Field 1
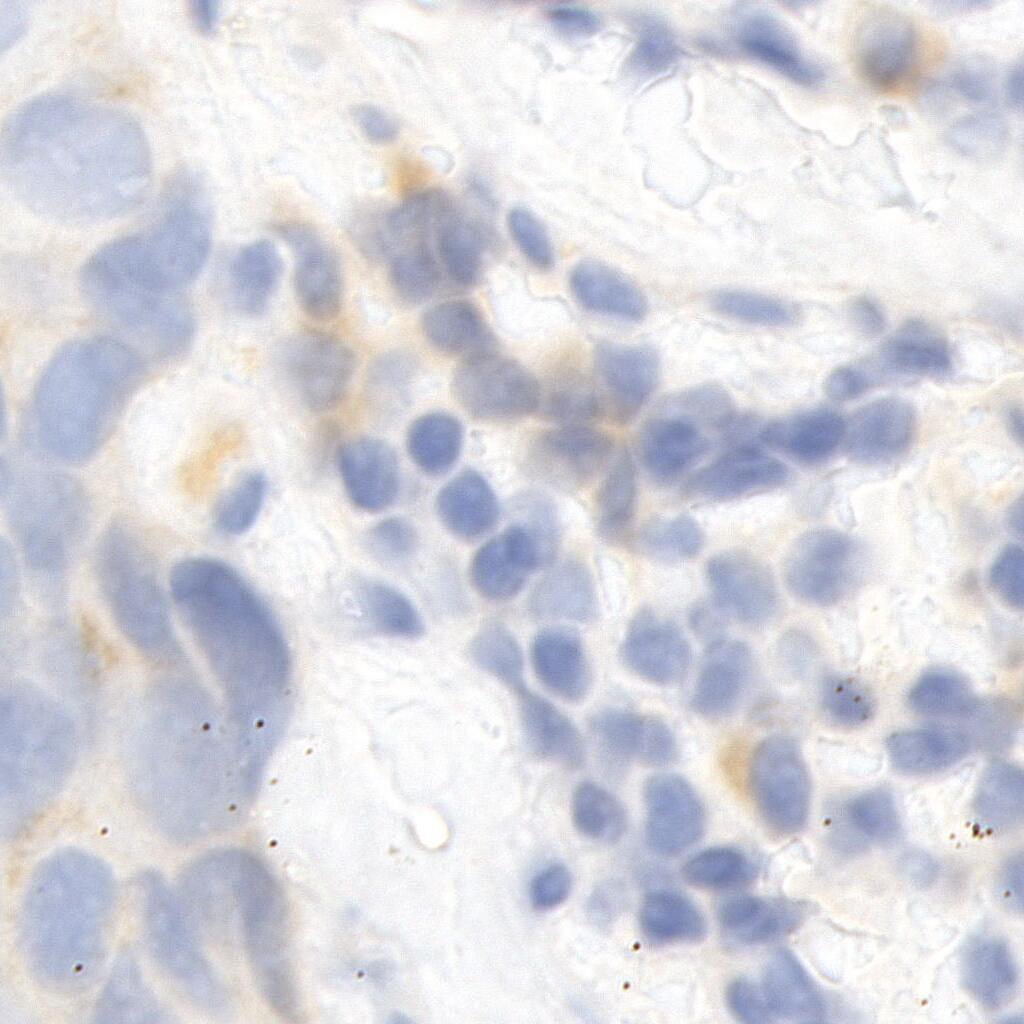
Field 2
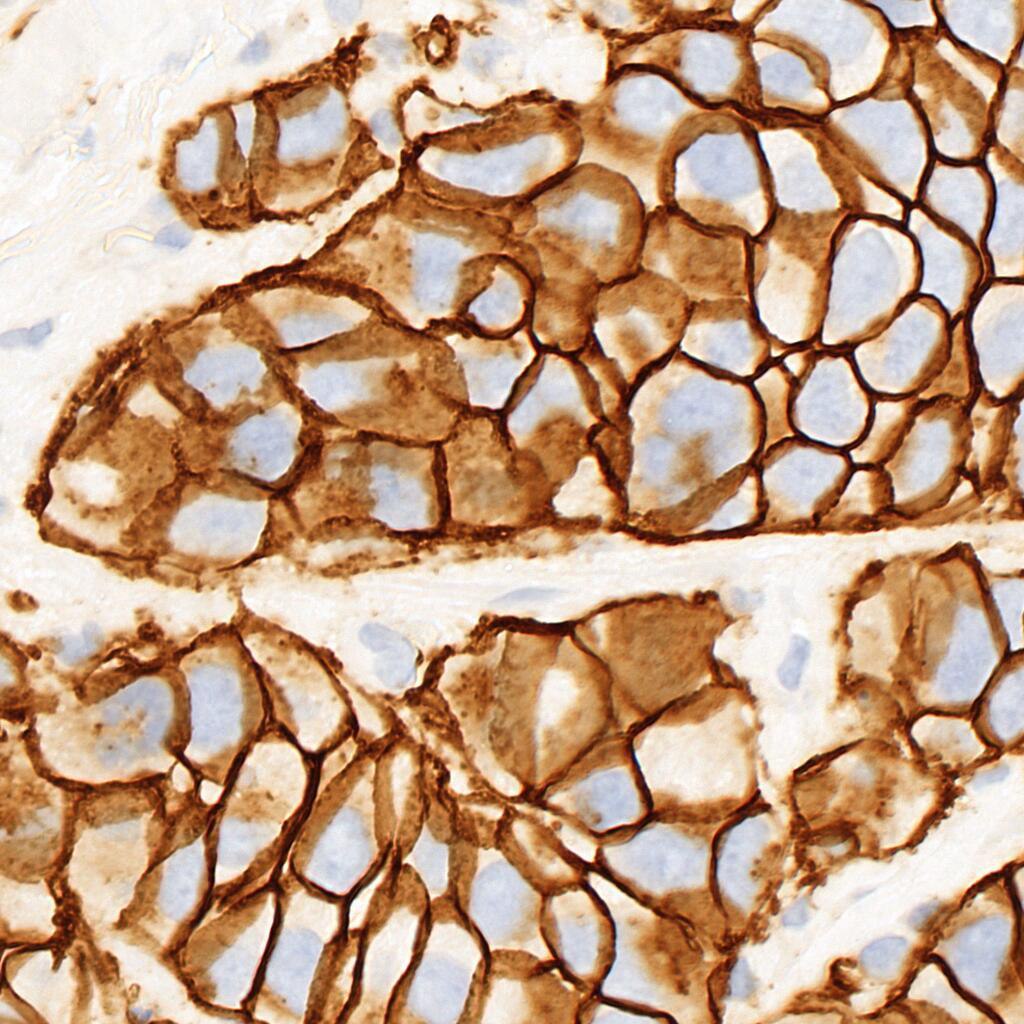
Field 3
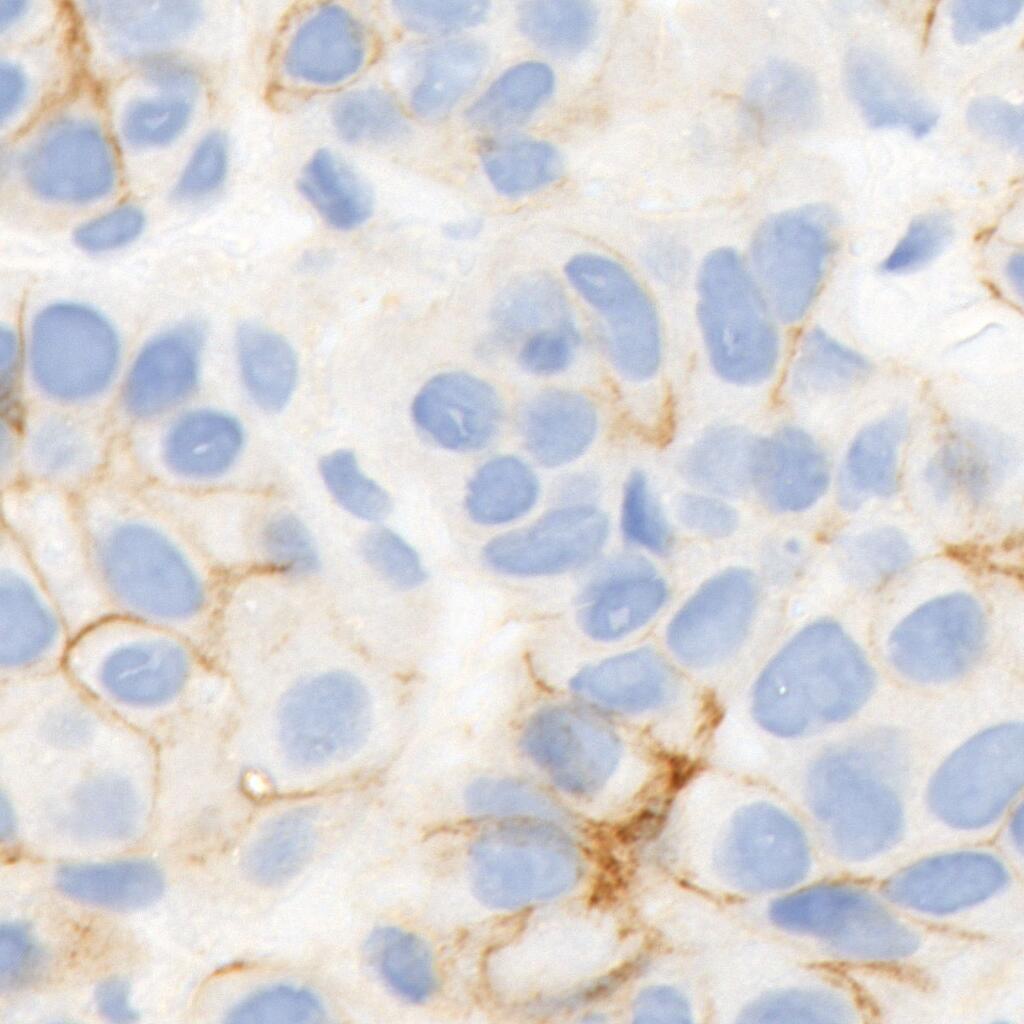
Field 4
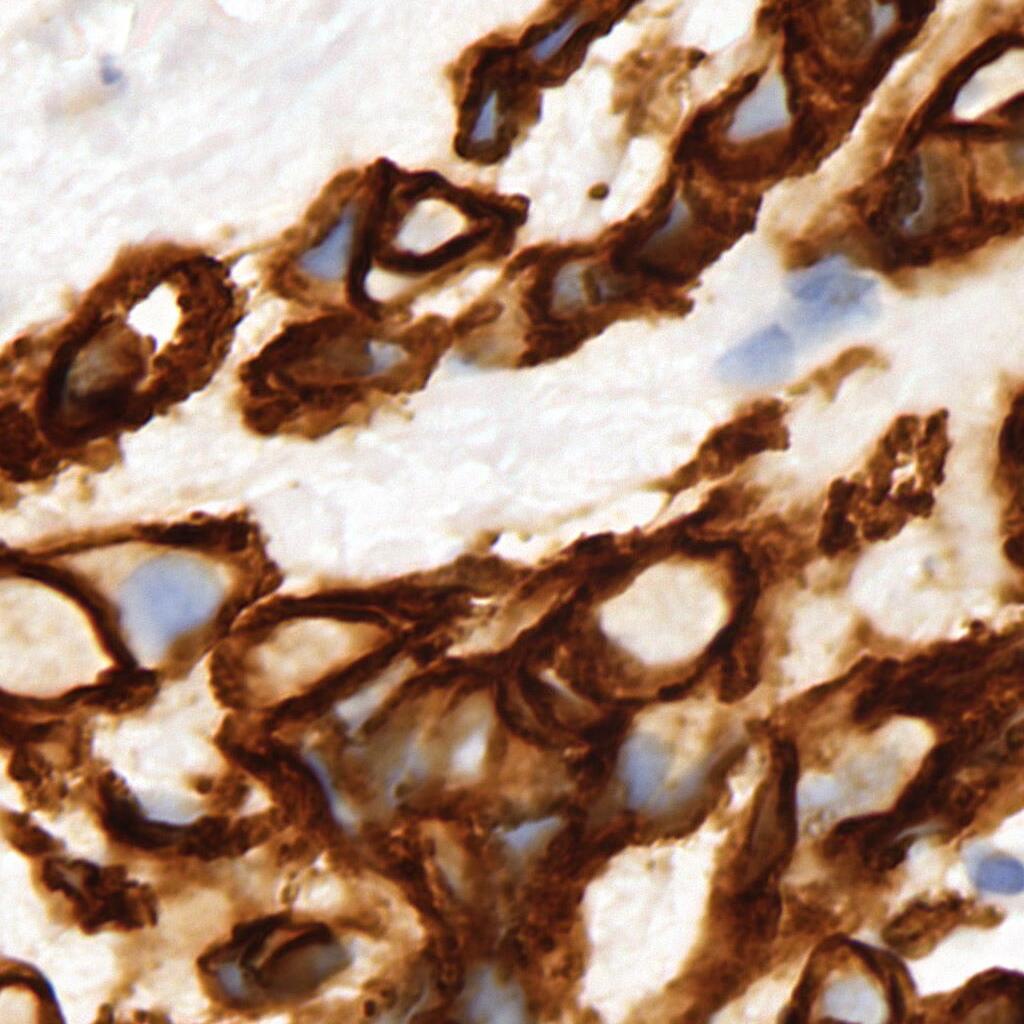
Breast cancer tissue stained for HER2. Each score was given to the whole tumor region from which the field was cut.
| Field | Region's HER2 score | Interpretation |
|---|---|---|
| 1 | 0 | negative |
| 2 | 3+ | positive |
| 3 | 1+ | negative |
| 4 | 3+ | positive |